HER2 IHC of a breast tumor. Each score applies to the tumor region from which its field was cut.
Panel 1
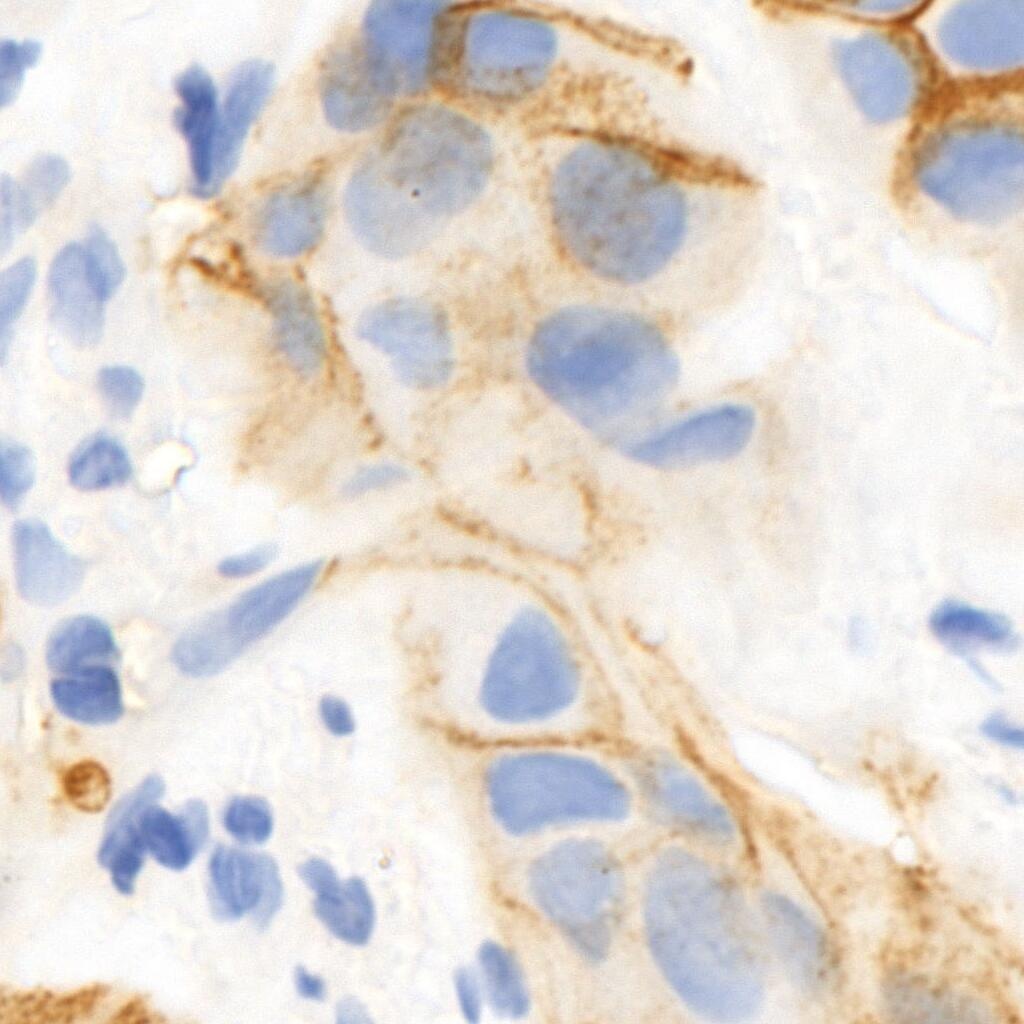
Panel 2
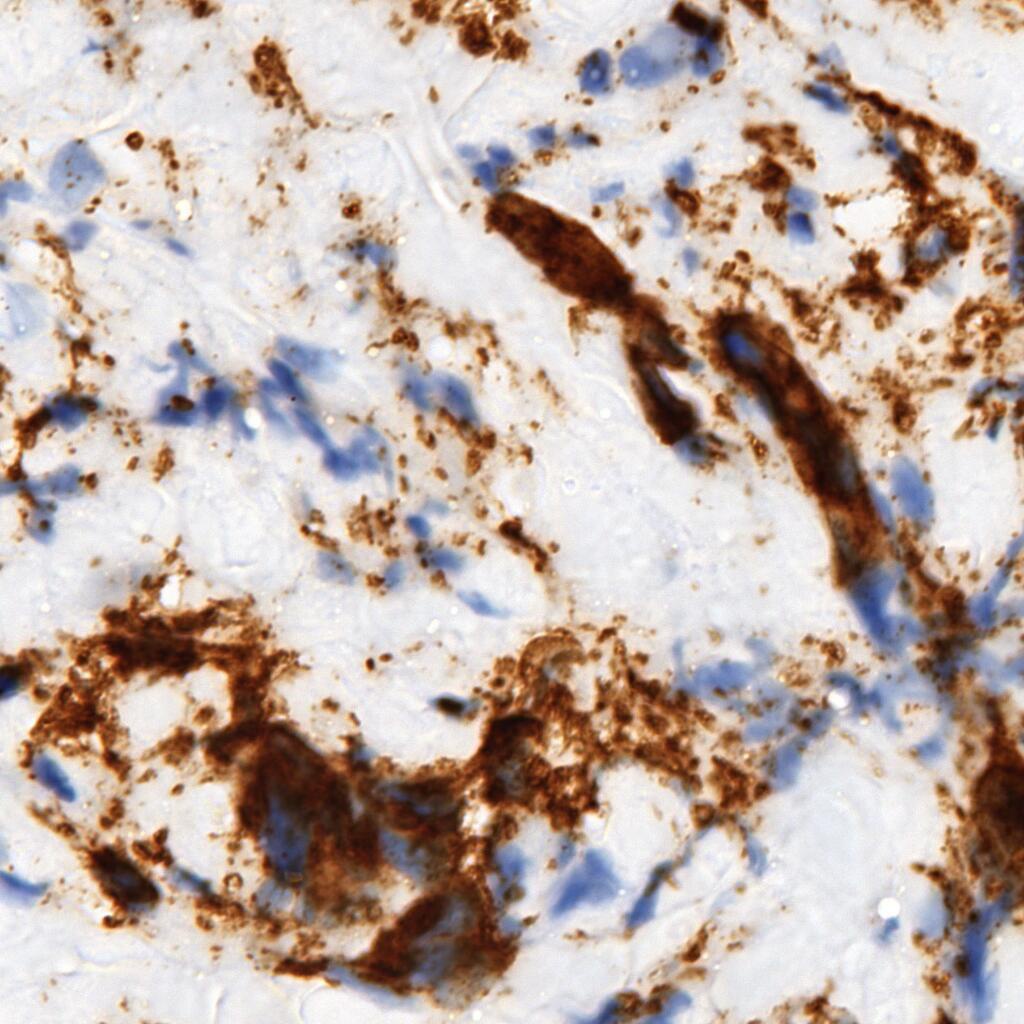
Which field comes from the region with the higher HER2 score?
The region of Panel 2 (3+) scores higher than the region of Panel 1 (2+).
Panel 1: equivocal.
Panel 2: positive.